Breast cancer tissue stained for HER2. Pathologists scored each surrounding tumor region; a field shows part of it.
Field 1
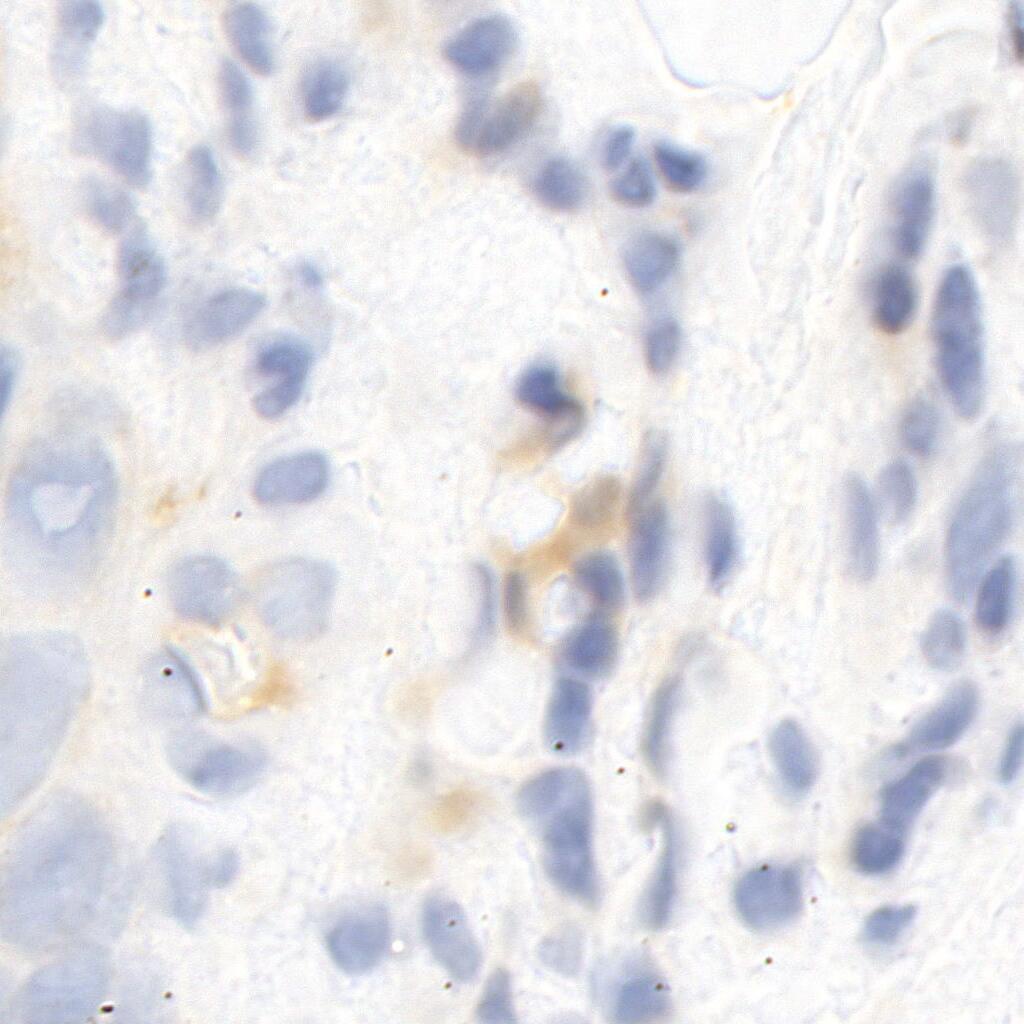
Region's HER2 IHC score: 0
Interpretation: negative
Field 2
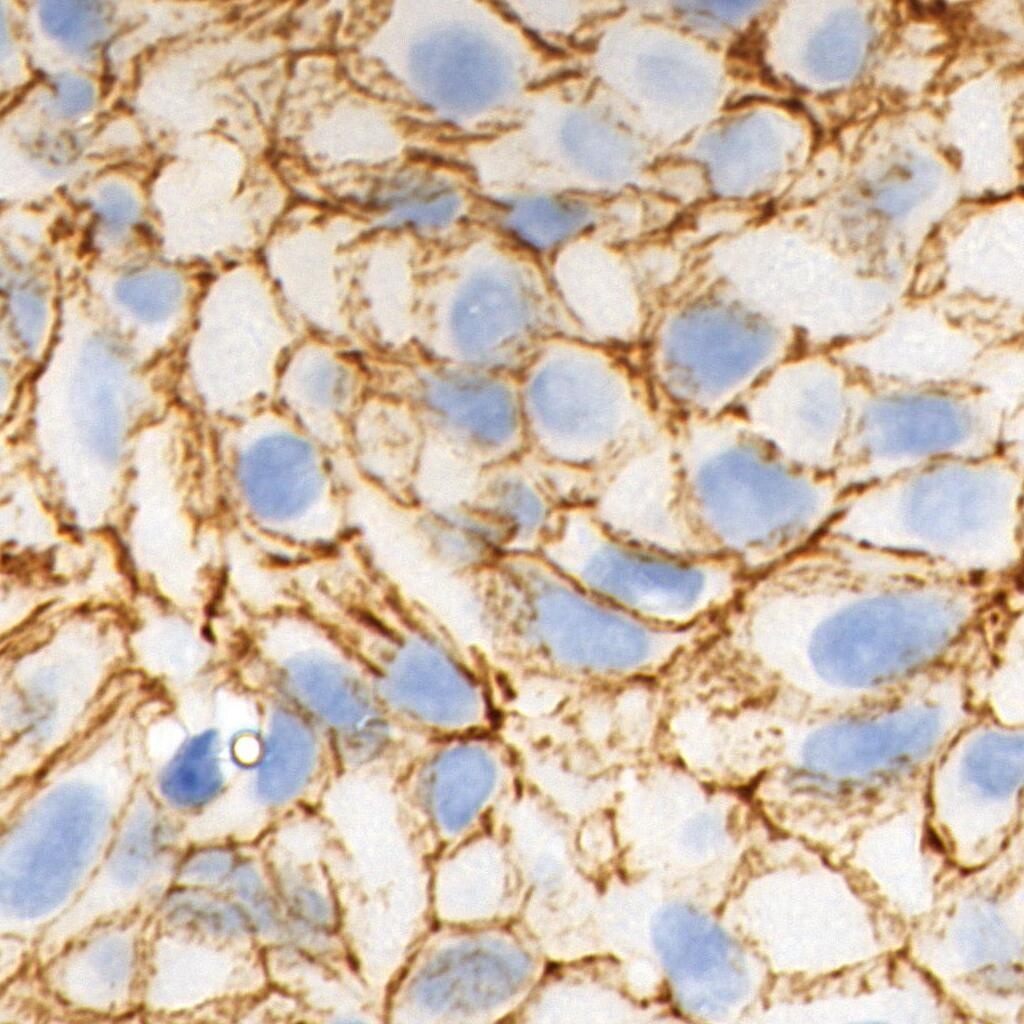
Region's HER2 IHC score: 2+
Interpretation: equivocal